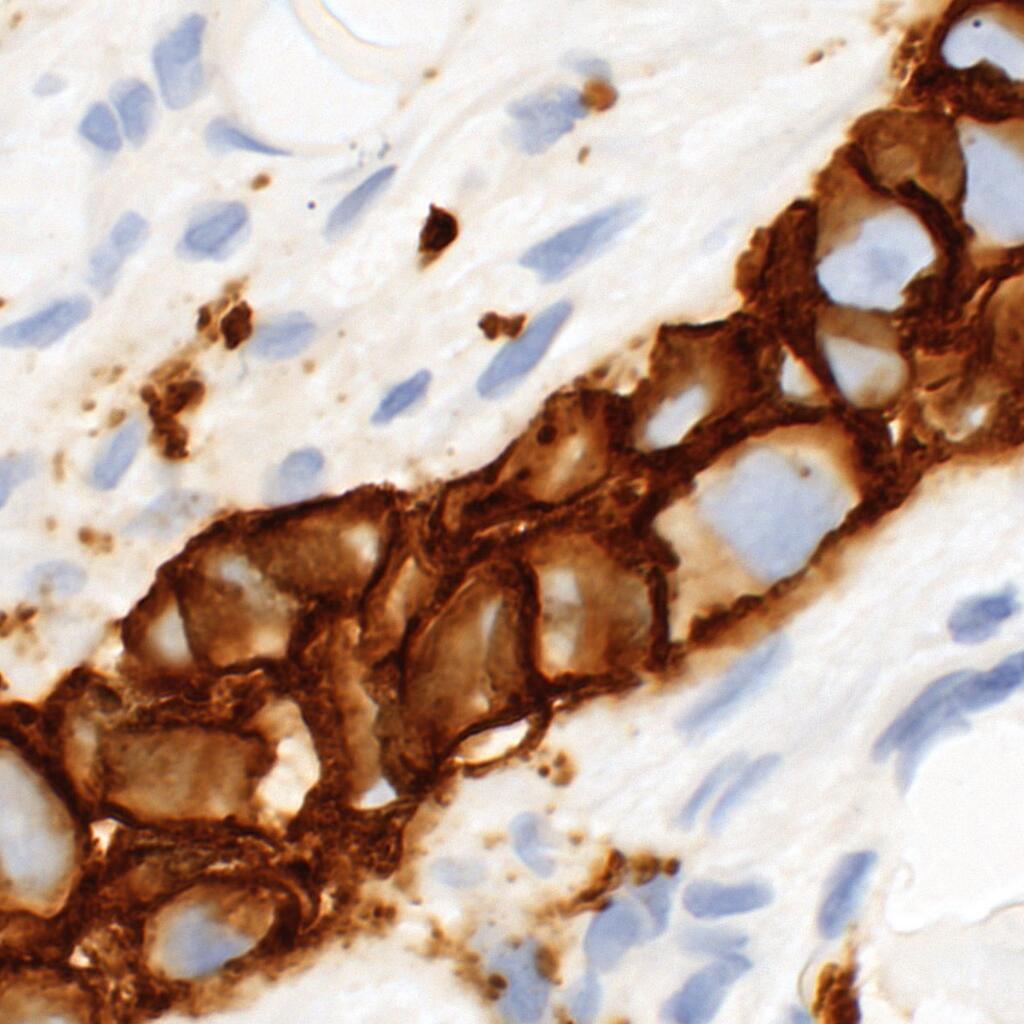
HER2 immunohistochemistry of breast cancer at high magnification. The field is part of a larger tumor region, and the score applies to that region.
HER2 score of the region: 3+
Interpretation: positive